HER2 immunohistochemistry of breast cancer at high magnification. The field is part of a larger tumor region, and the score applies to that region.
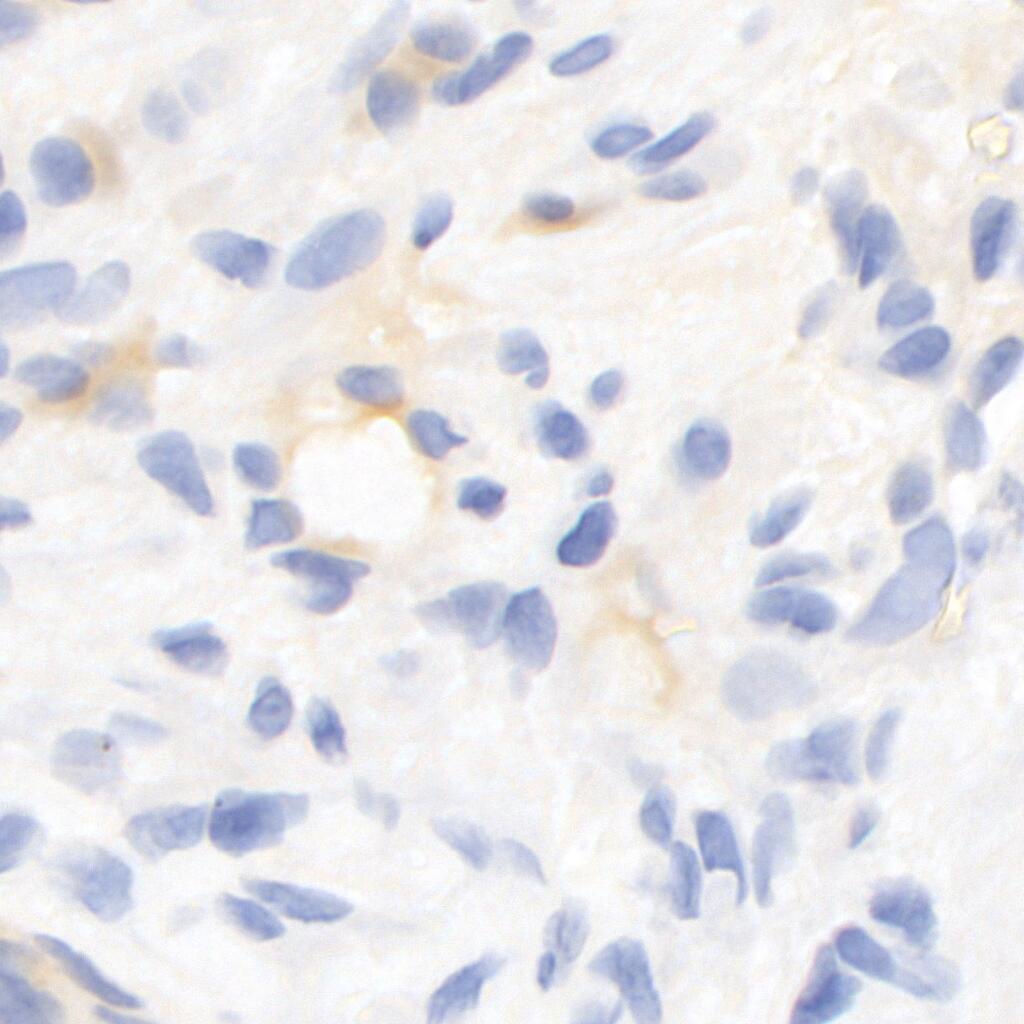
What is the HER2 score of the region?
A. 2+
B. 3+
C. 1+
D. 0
D. 0